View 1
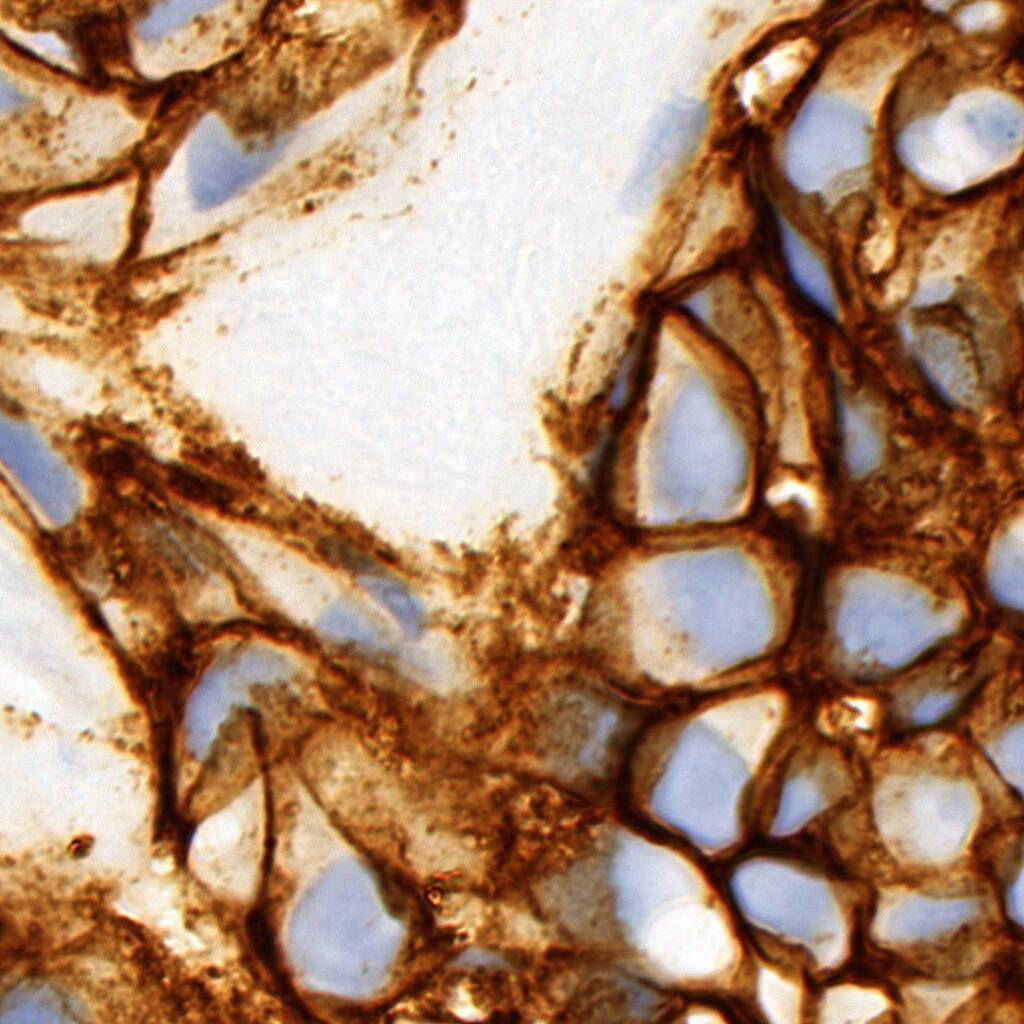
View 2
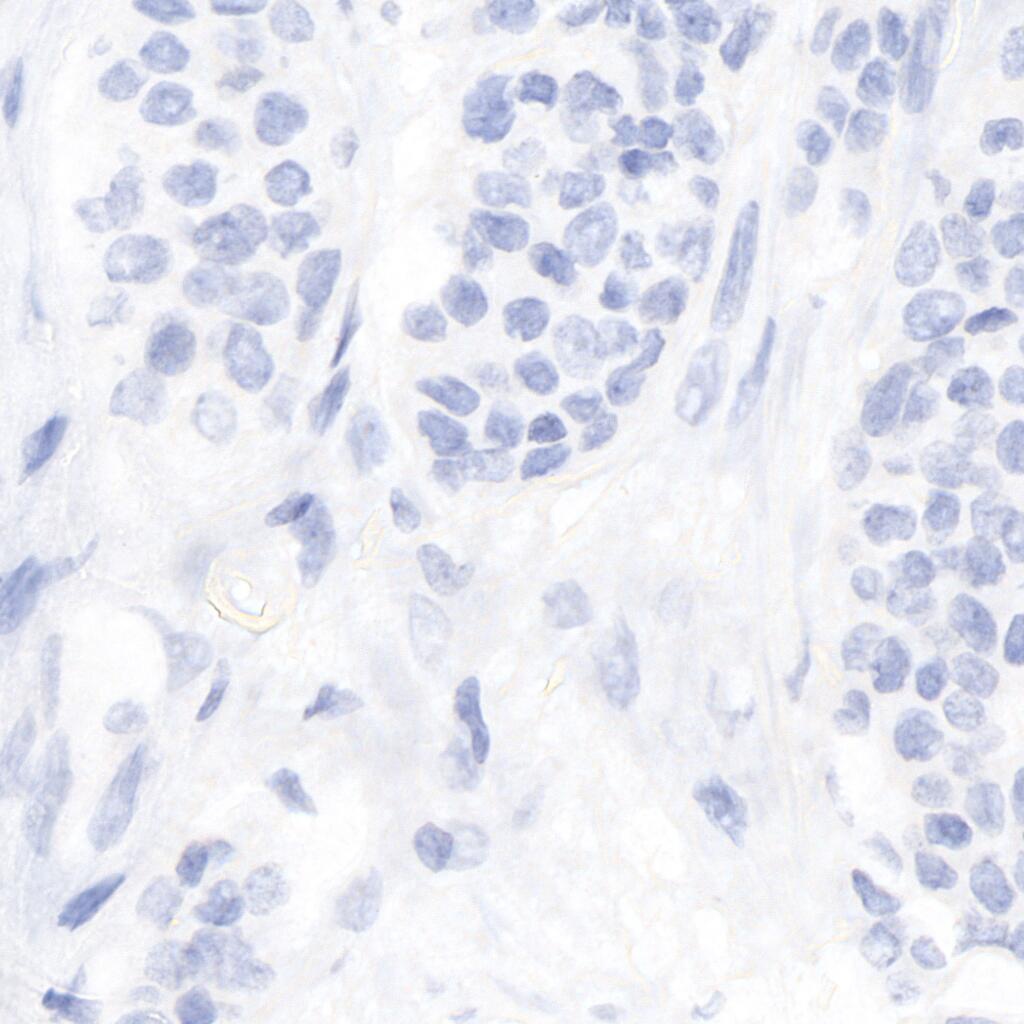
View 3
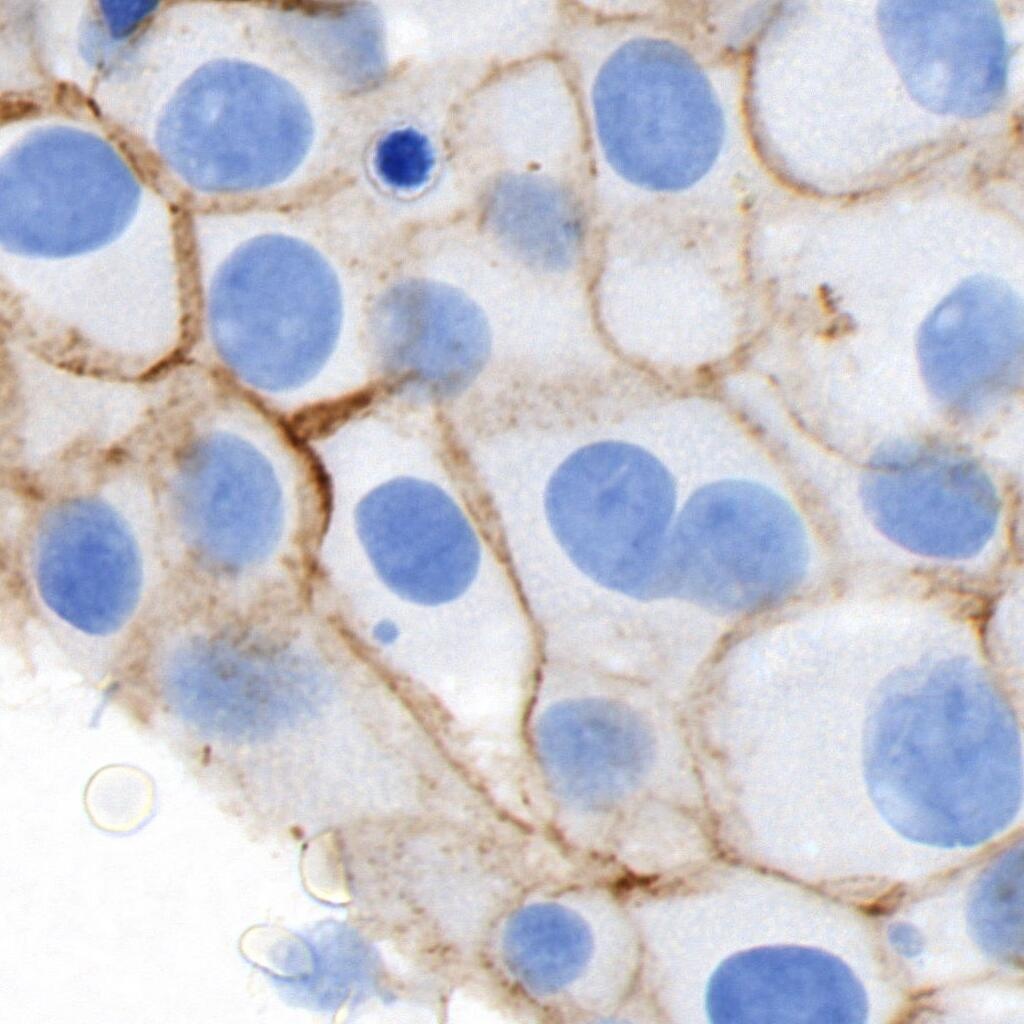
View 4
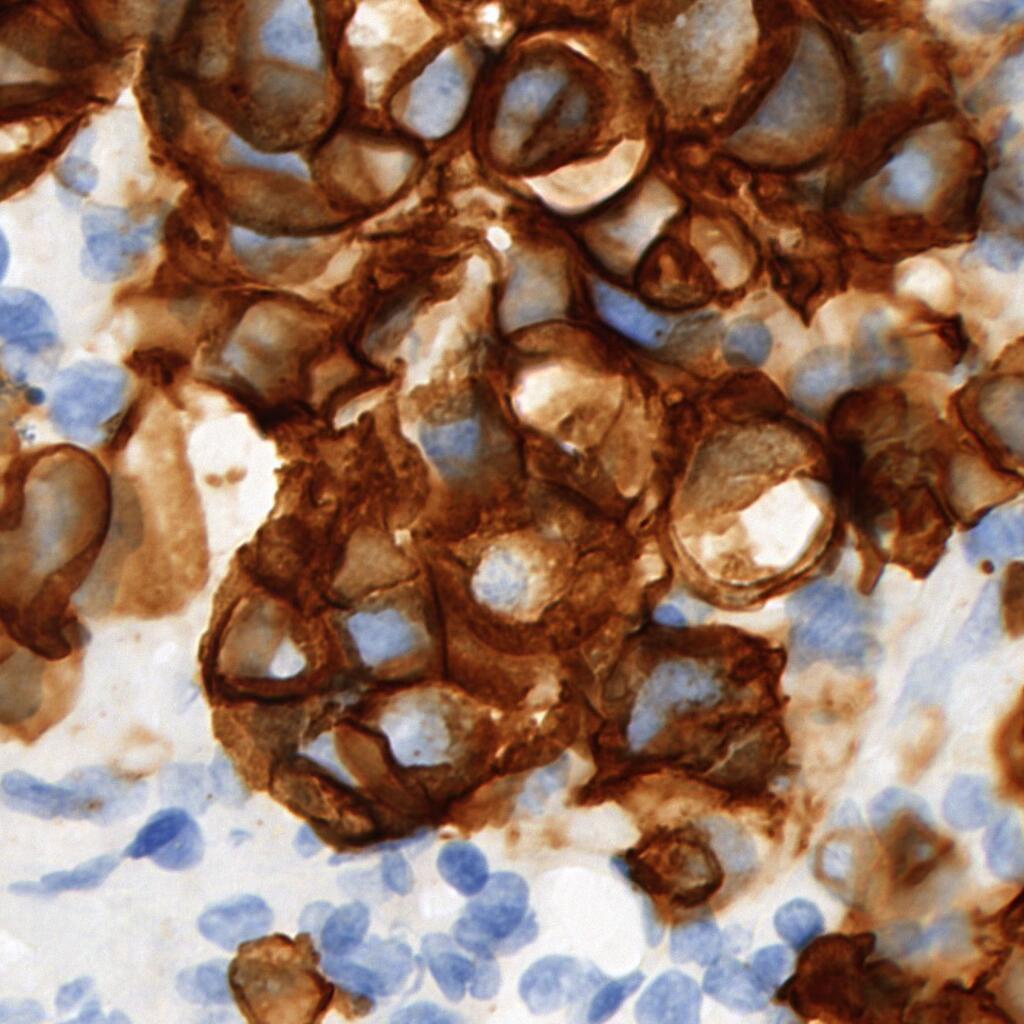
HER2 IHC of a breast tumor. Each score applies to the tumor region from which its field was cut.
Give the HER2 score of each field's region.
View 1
The region scores 3+, which is positive. One field does not decide a patient's score, which is read over all tumor cells in the specimen.
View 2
The region scores 0, which is negative.
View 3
Region's HER2 IHC score: 2+ (equivocal).
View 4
The region scores 3+, a score defined as intense, complete circumferential membrane staining in over 10% of tumor cells. The result is positive.